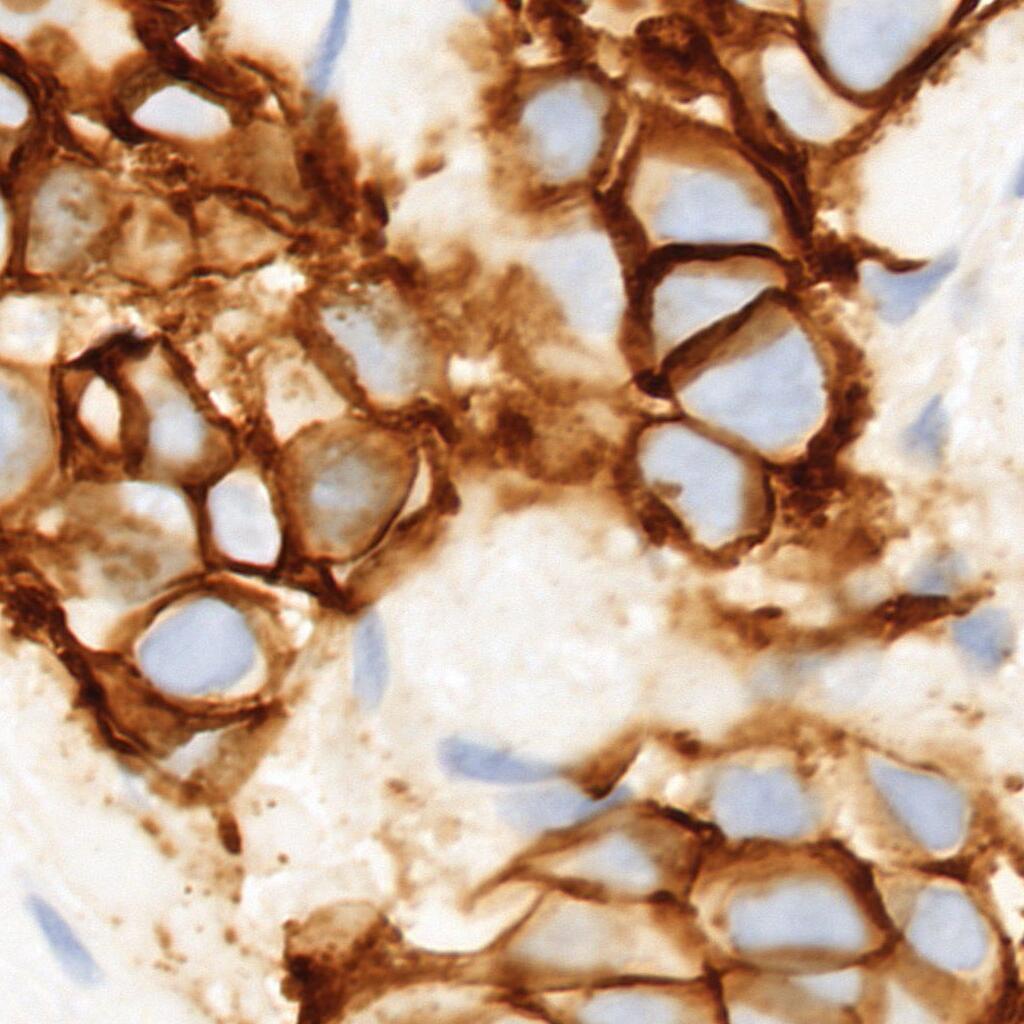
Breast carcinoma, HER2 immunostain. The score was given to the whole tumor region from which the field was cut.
IHC score of the tumor region: 3+ (positive).